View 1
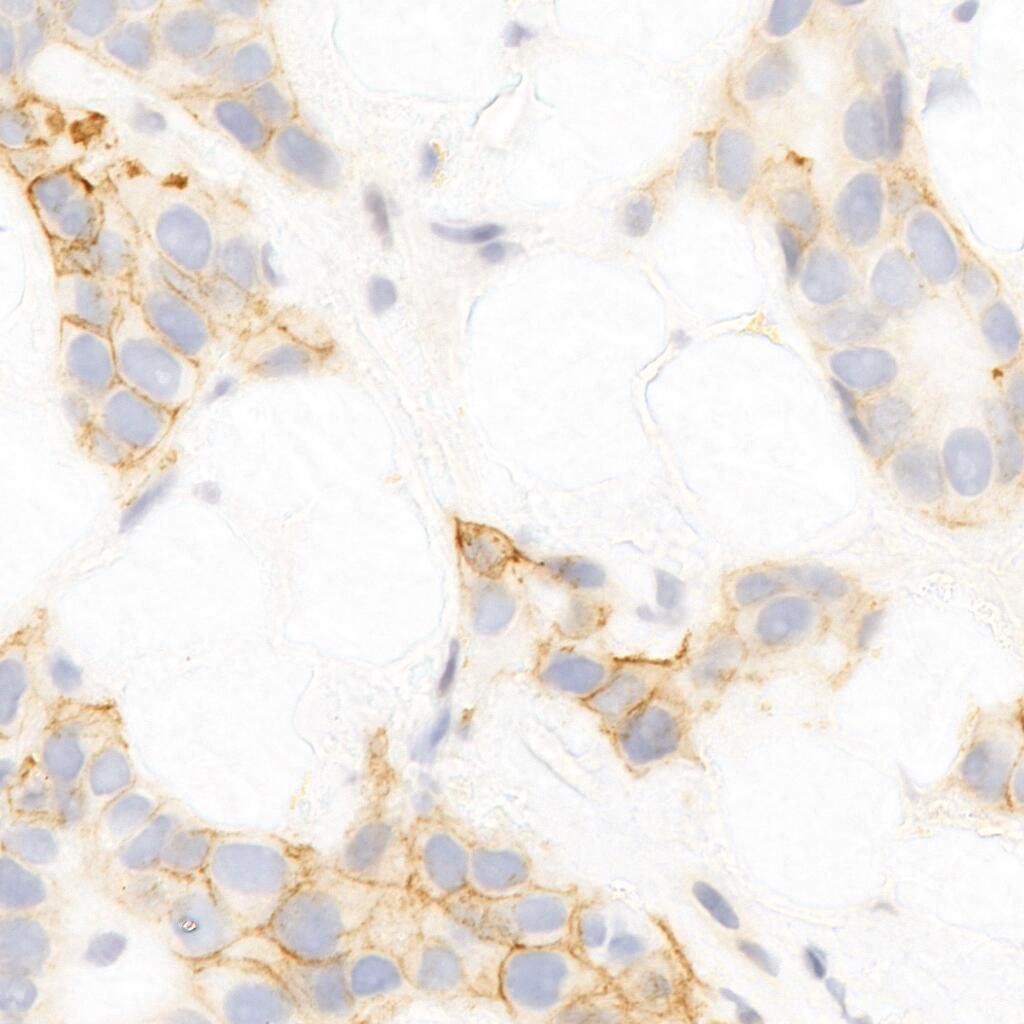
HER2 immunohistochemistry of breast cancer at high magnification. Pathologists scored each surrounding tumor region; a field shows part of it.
The region is negative for HER2 by immunohistochemistry (score 1+).
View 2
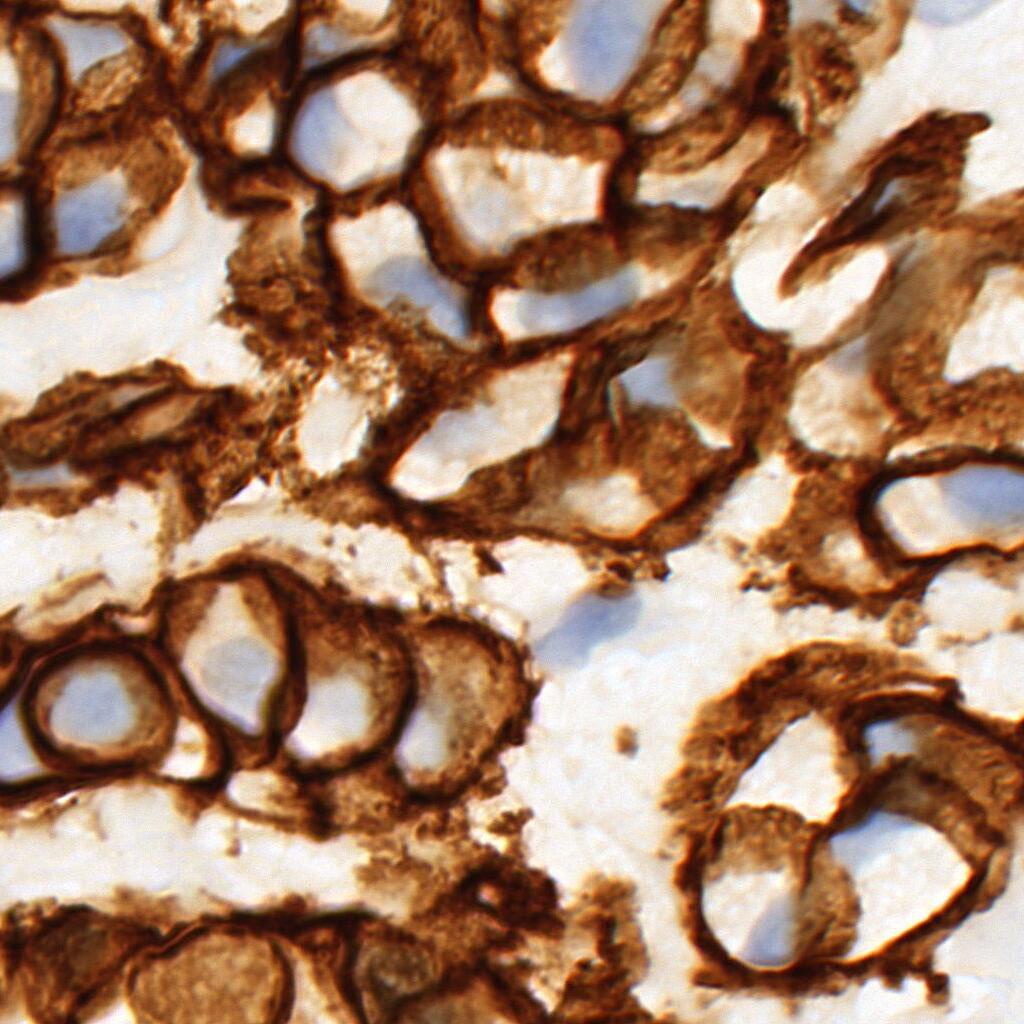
The region scores 3+, a score defined as strong, complete circumferential membrane staining in more than 10% of tumor cells. The result is positive.